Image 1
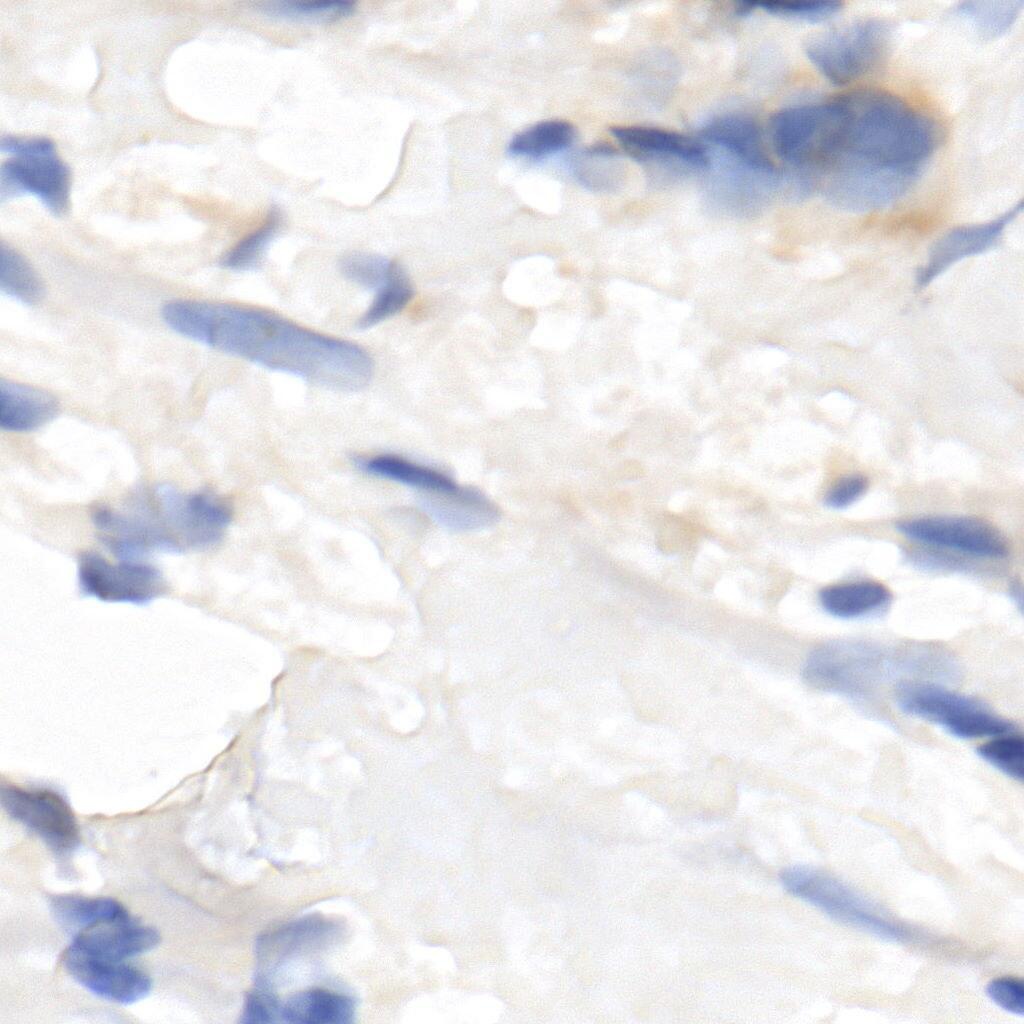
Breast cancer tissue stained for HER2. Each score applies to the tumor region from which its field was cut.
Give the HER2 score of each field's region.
The region scores 1+, which is negative.
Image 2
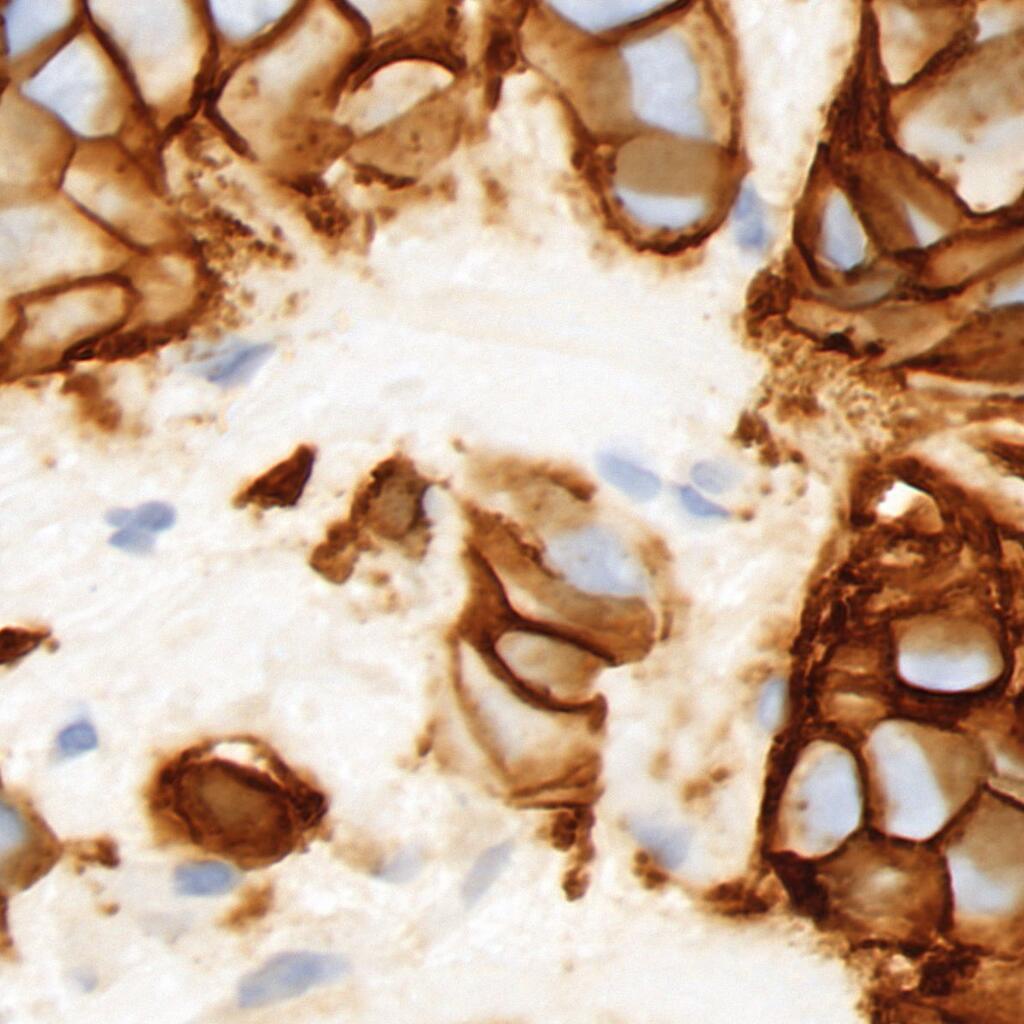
IHC score of the tumor region: 3+ (positive).
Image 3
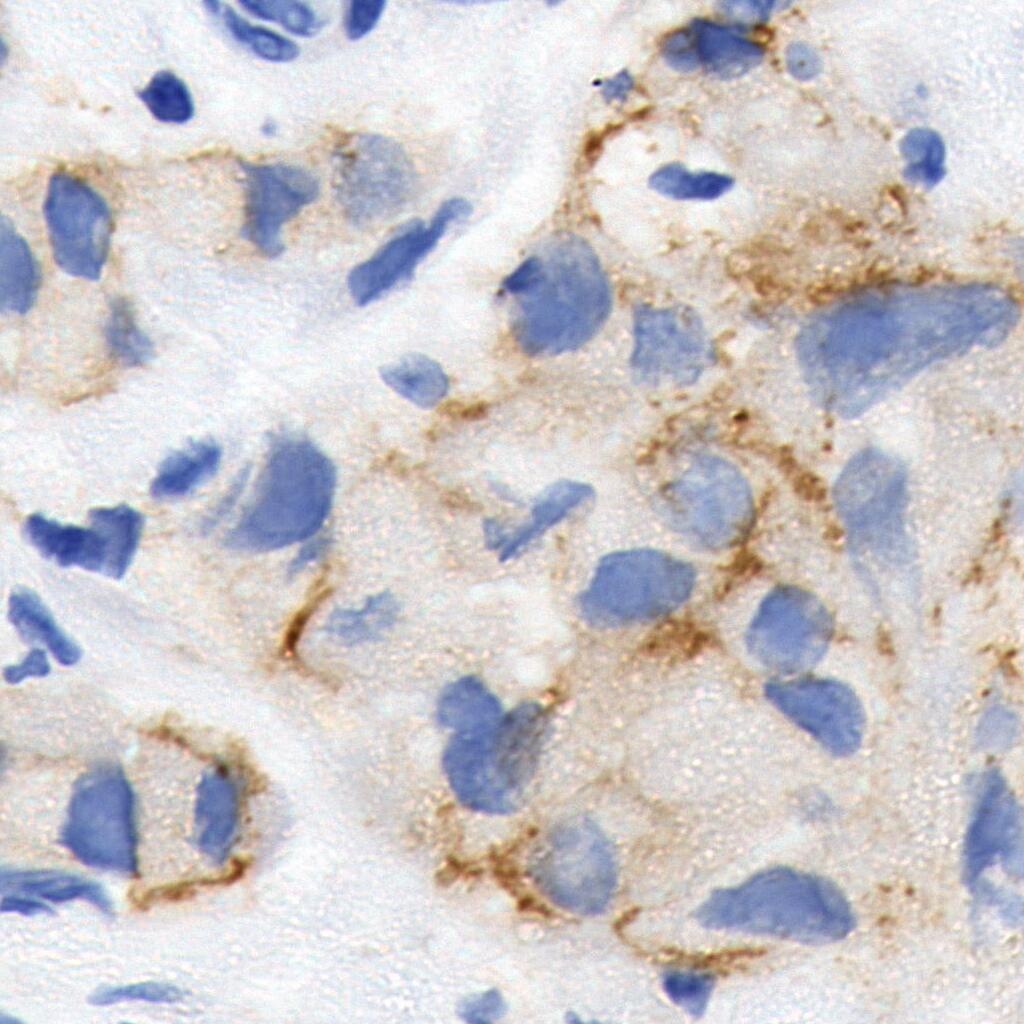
Region's HER2 IHC score: 2+, equivocal.